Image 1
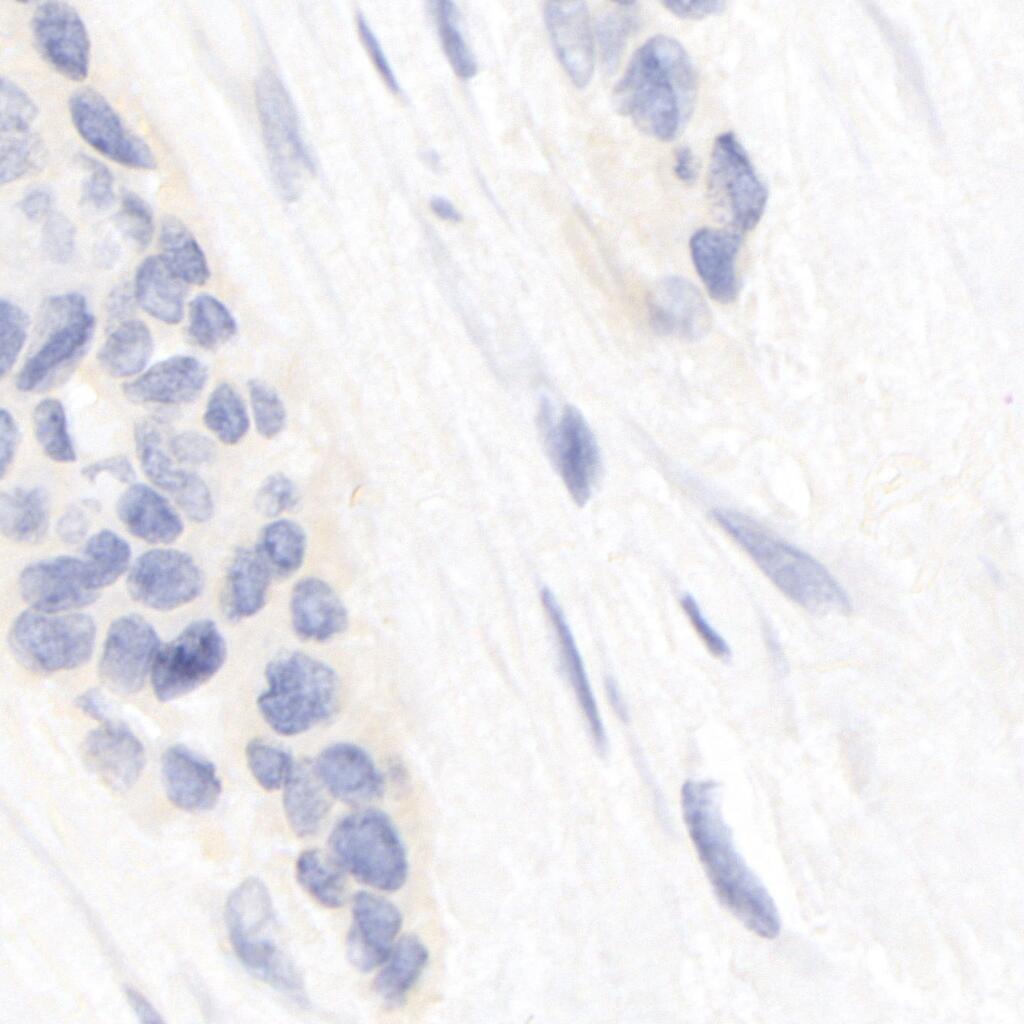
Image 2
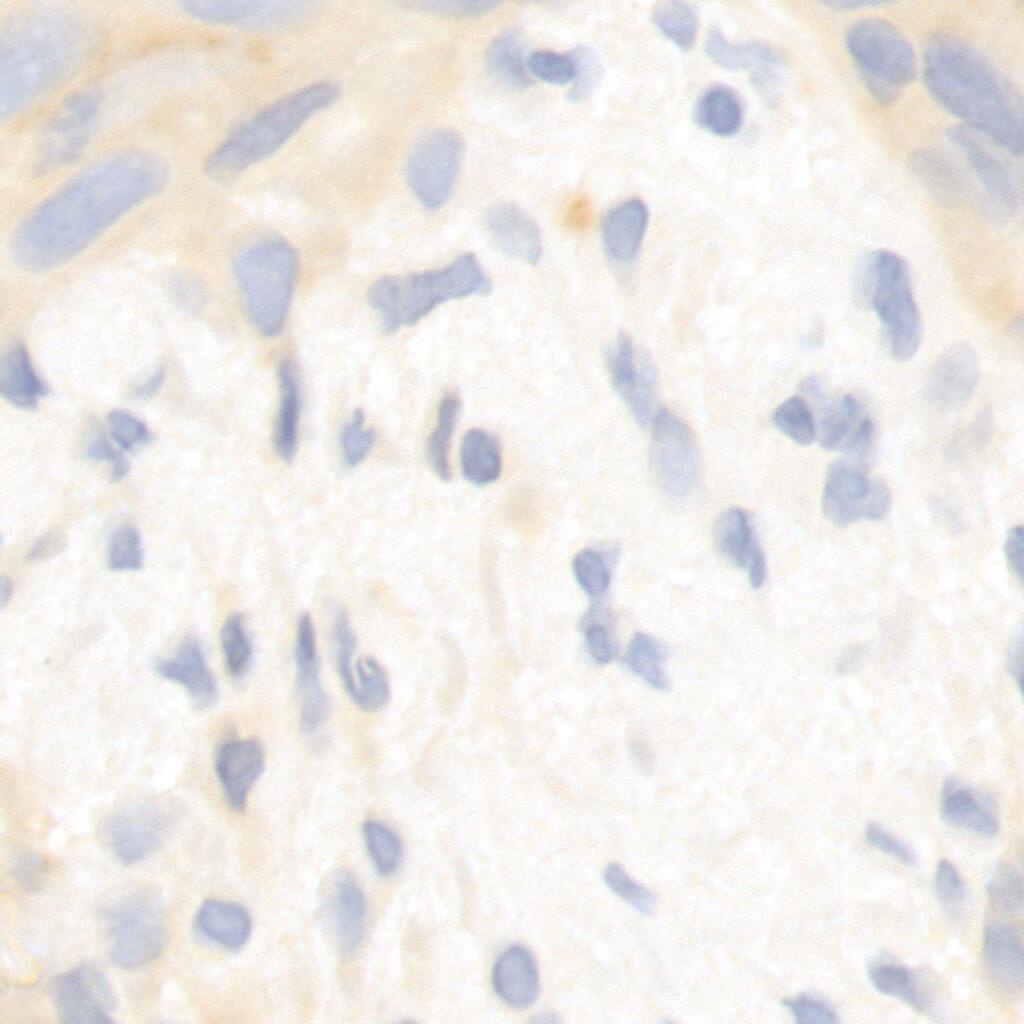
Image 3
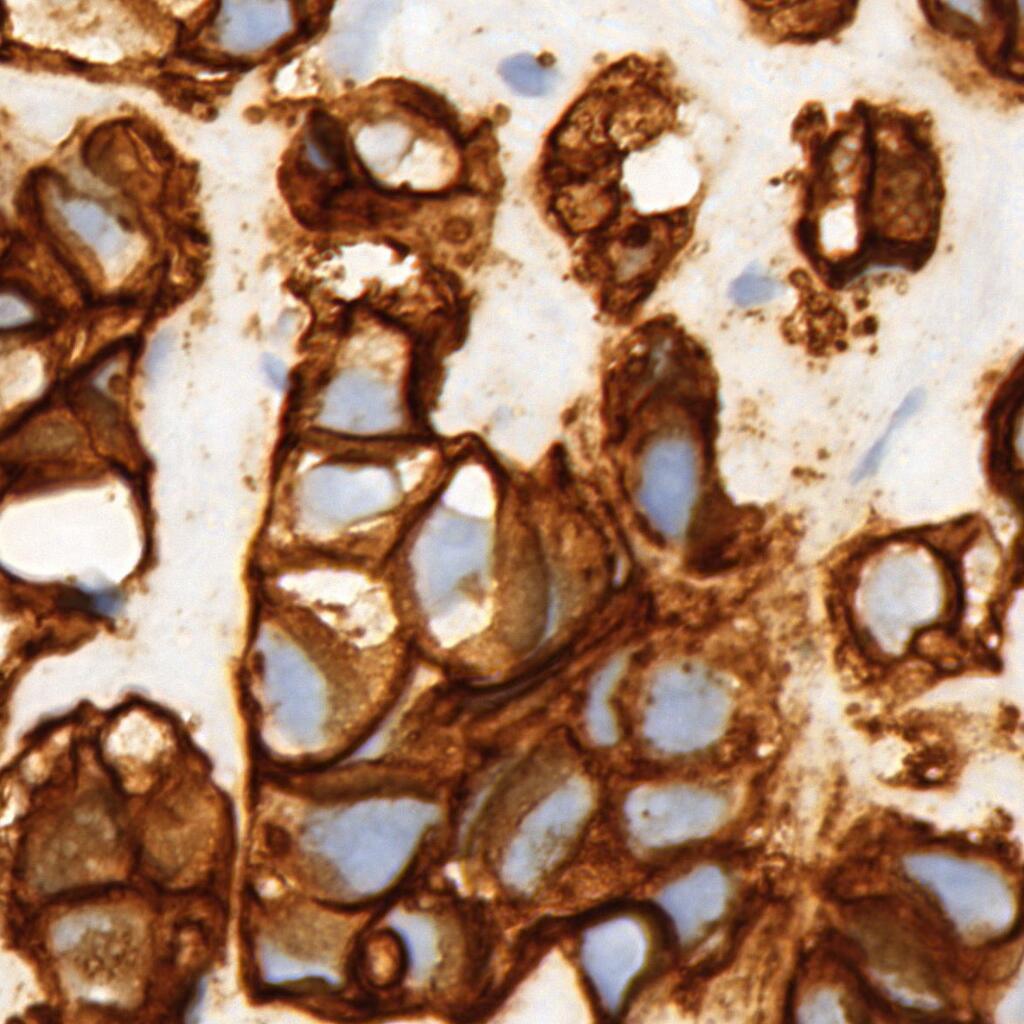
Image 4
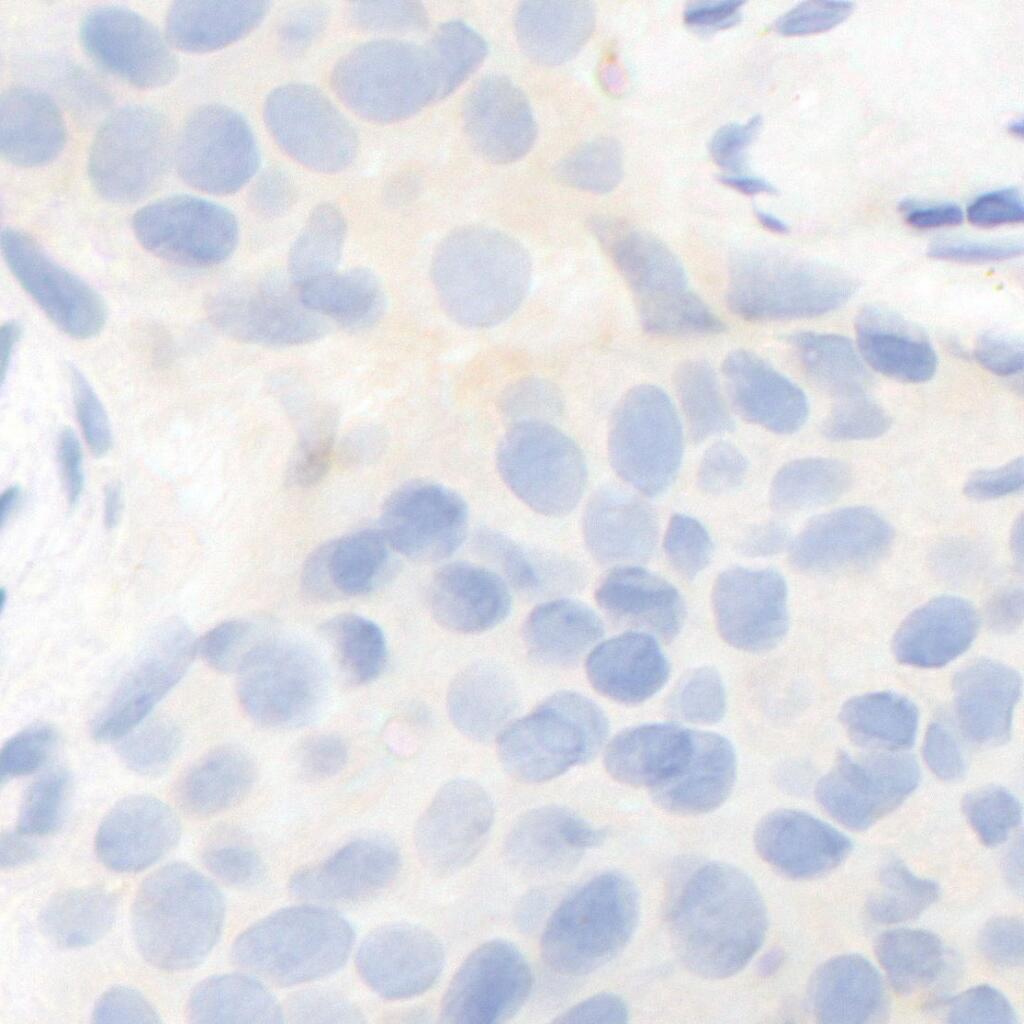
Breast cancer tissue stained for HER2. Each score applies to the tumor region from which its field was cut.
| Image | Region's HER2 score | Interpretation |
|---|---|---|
| 1 | 0 | negative |
| 2 | 1+ | negative |
| 3 | 3+ | positive |
| 4 | 0 | negative |